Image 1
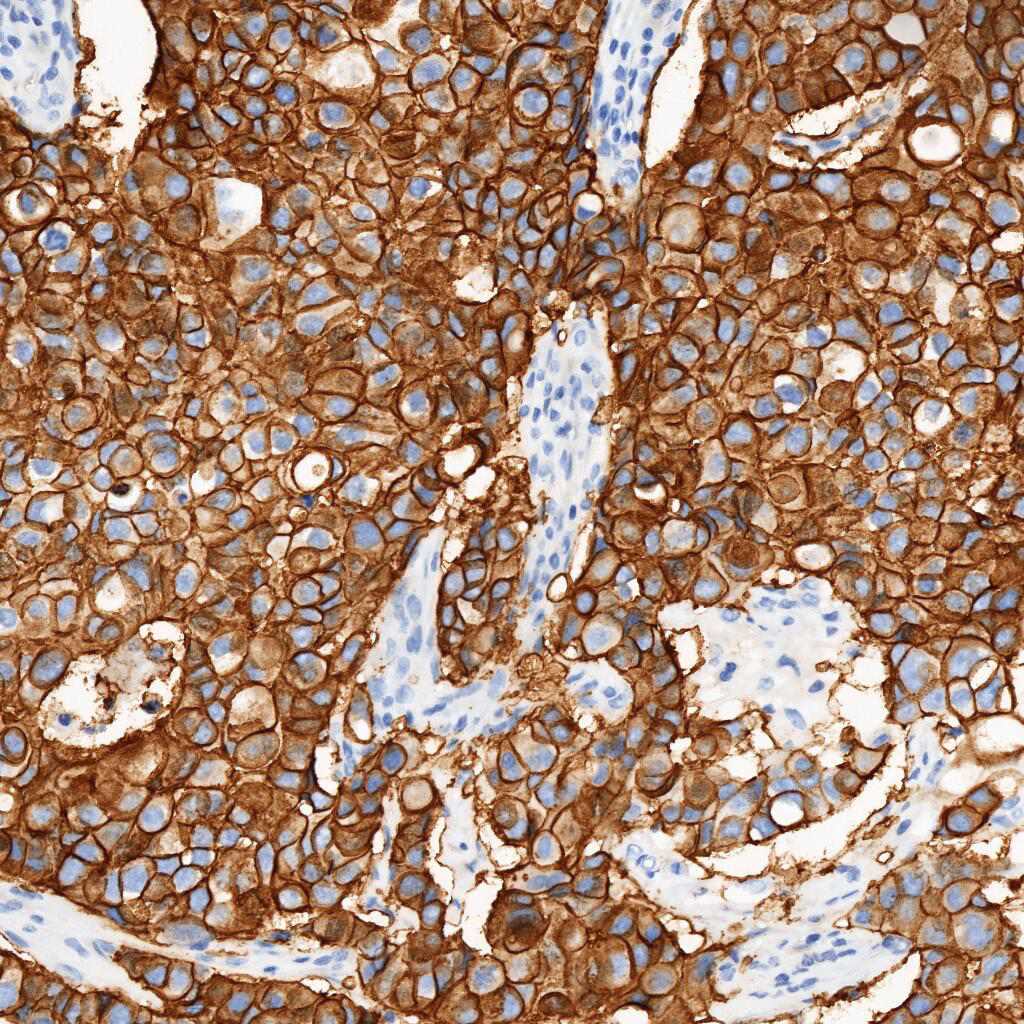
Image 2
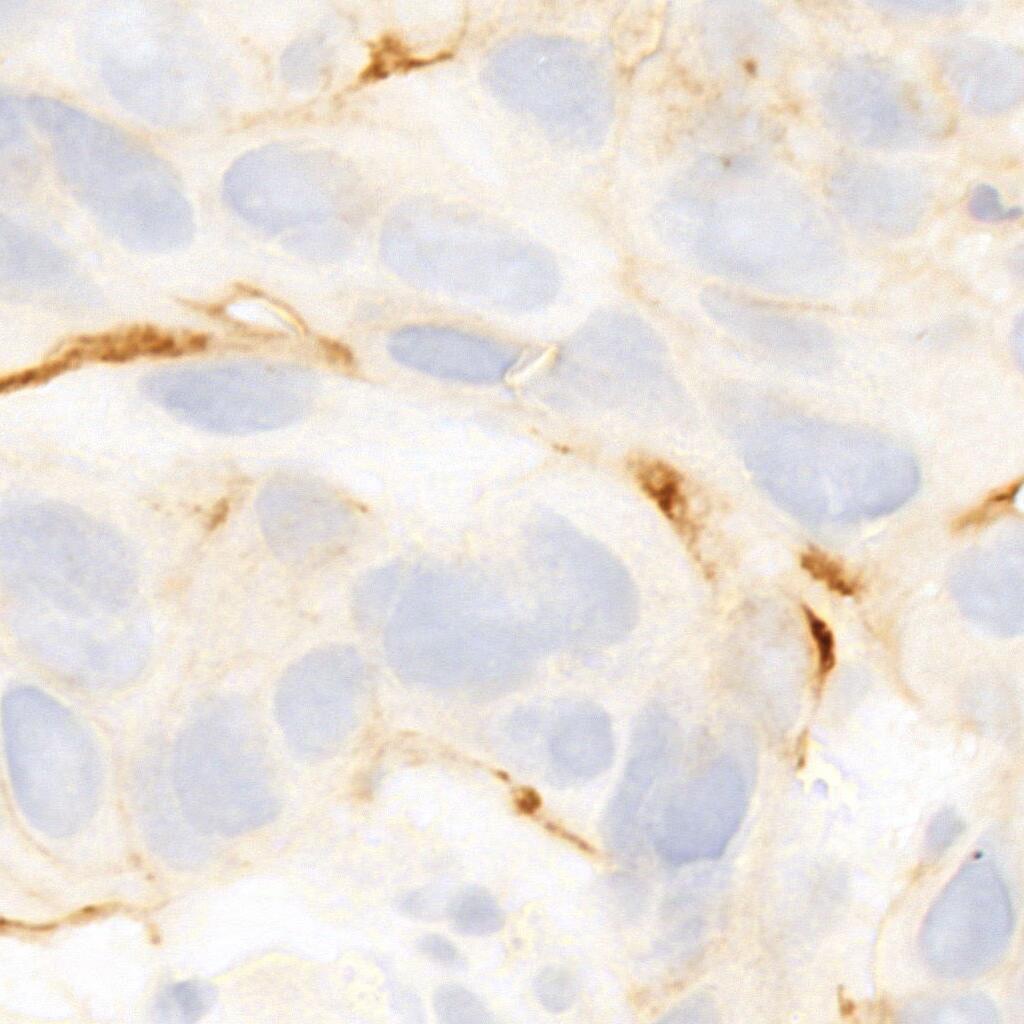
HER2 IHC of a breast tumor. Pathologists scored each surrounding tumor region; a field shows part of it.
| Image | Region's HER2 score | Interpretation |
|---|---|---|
| 1 | 3+ | positive |
| 2 | 1+ | negative |